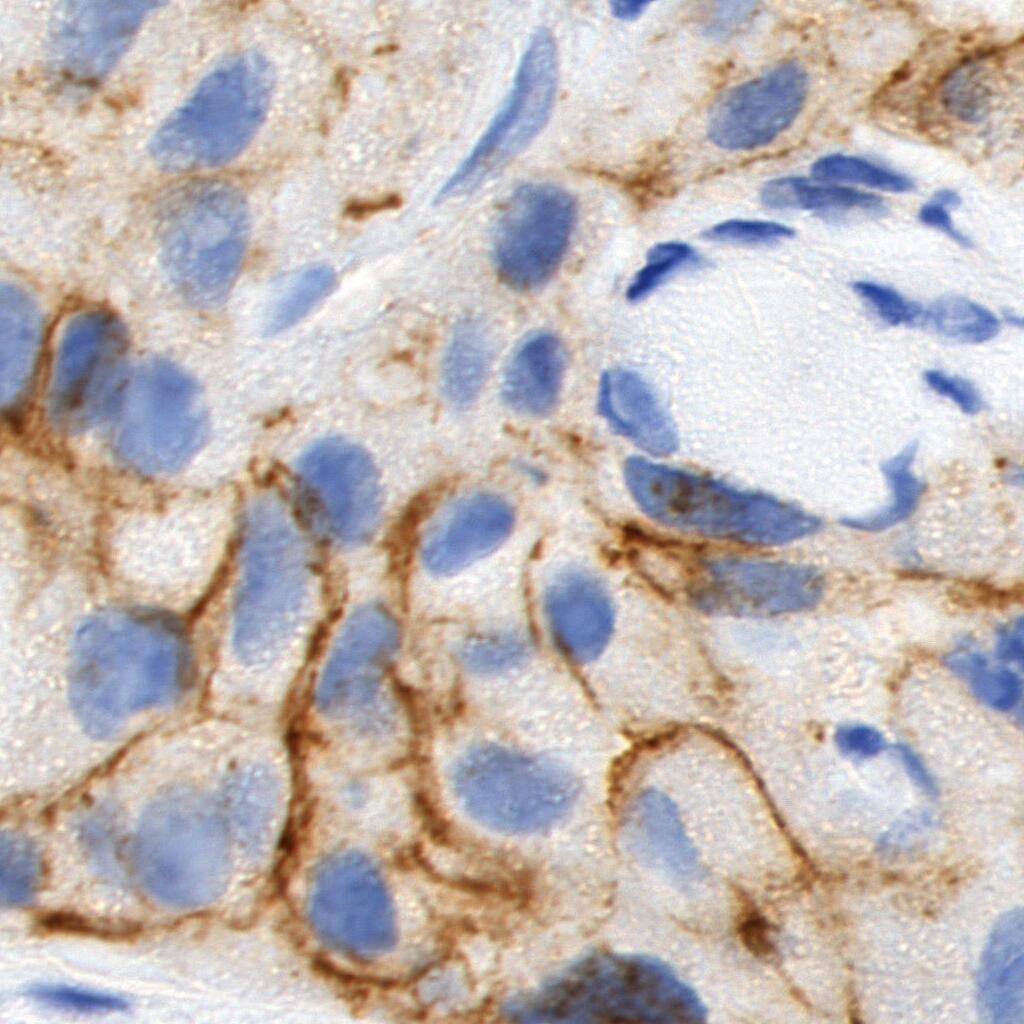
Immunostain for HER2 (ERBB2) on breast carcinoma, high-power view.
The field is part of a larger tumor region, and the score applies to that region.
{"region_her2_ihc_score": "2+", "interpretation": "equivocal"}